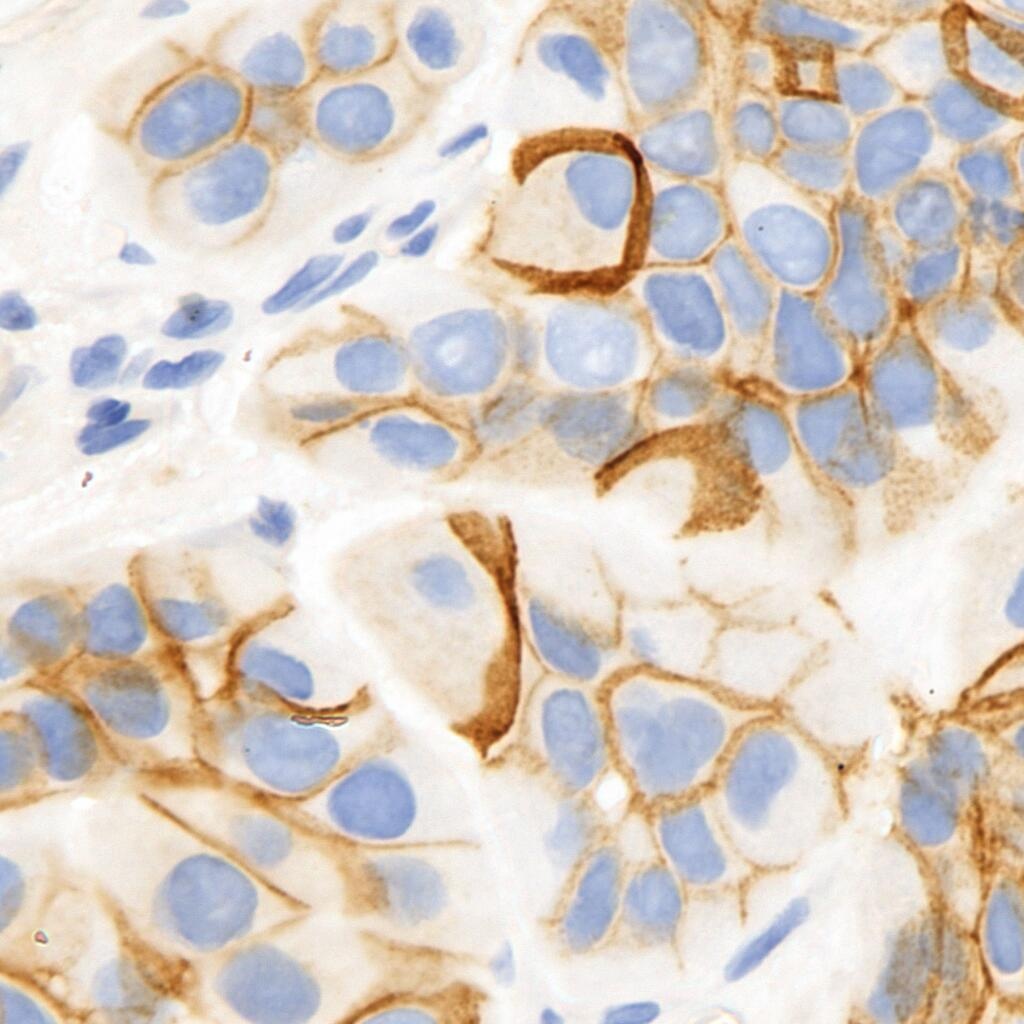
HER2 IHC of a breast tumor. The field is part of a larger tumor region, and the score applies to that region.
HER2 score of the region: 2+
Interpretation: equivocal